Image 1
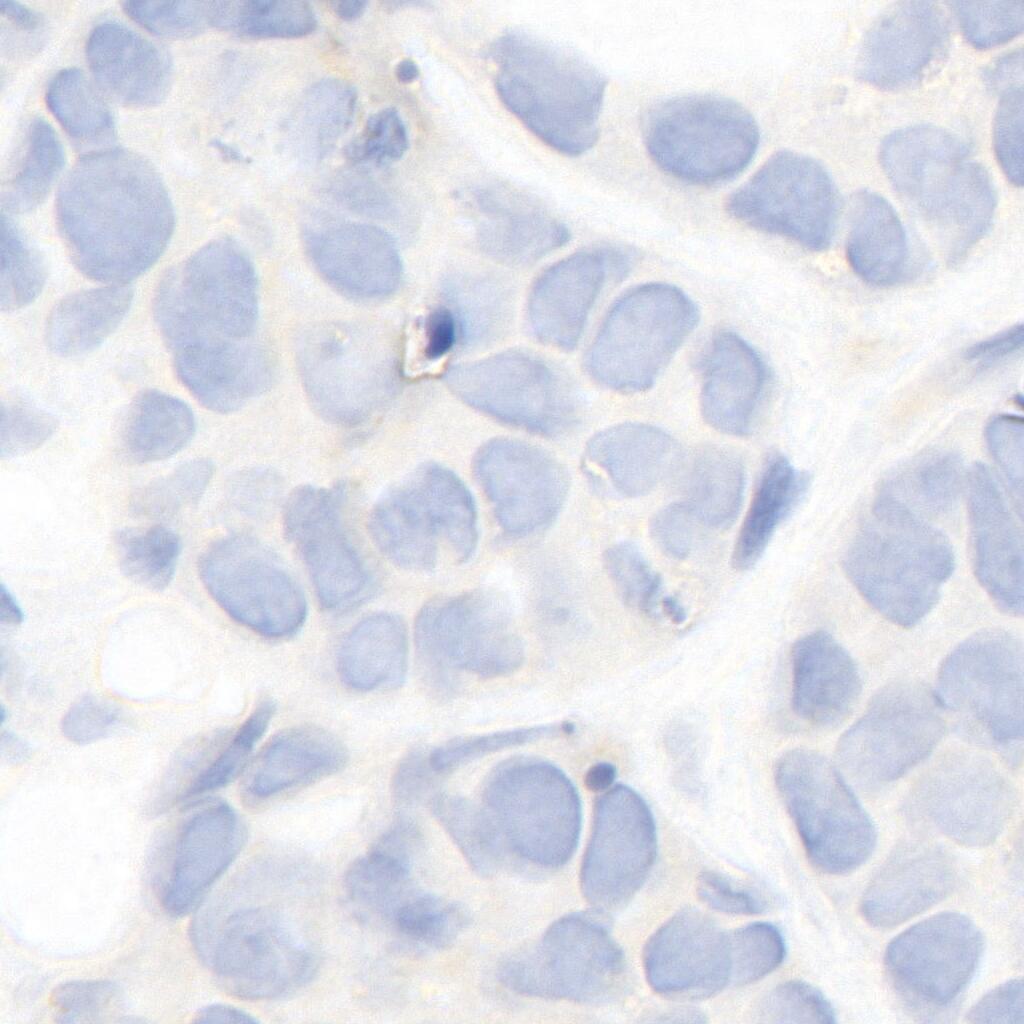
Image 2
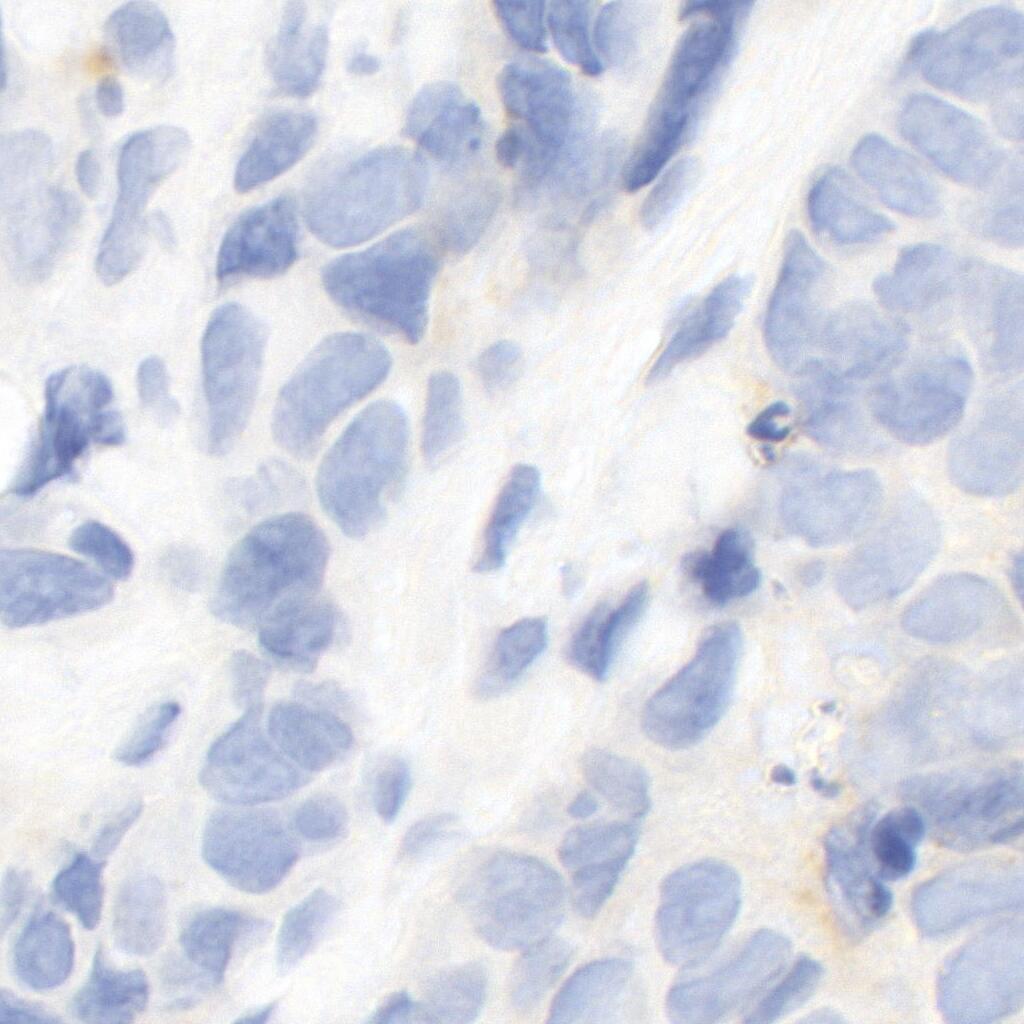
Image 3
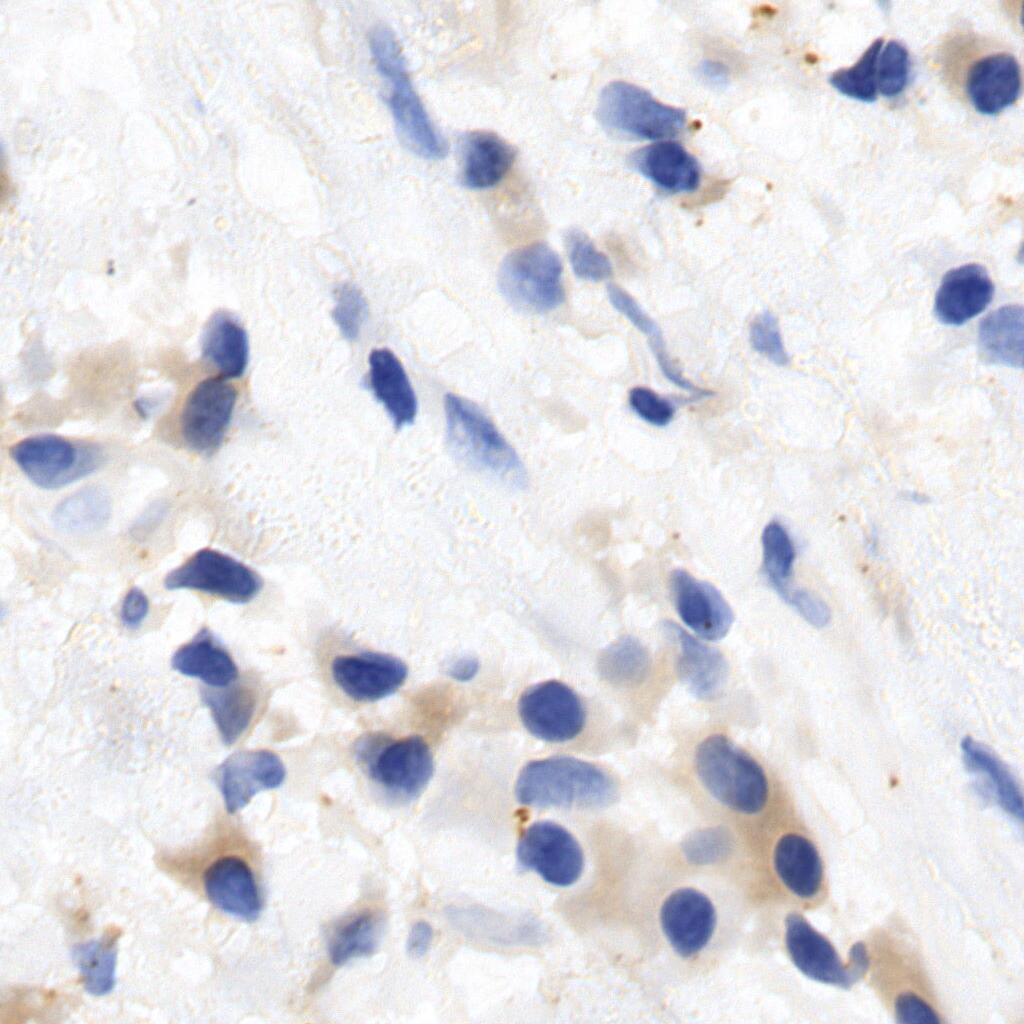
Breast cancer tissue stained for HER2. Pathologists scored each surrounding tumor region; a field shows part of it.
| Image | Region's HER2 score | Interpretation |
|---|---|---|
| 1 | 0 | negative |
| 2 | 0 | negative |
| 3 | 0 | negative |